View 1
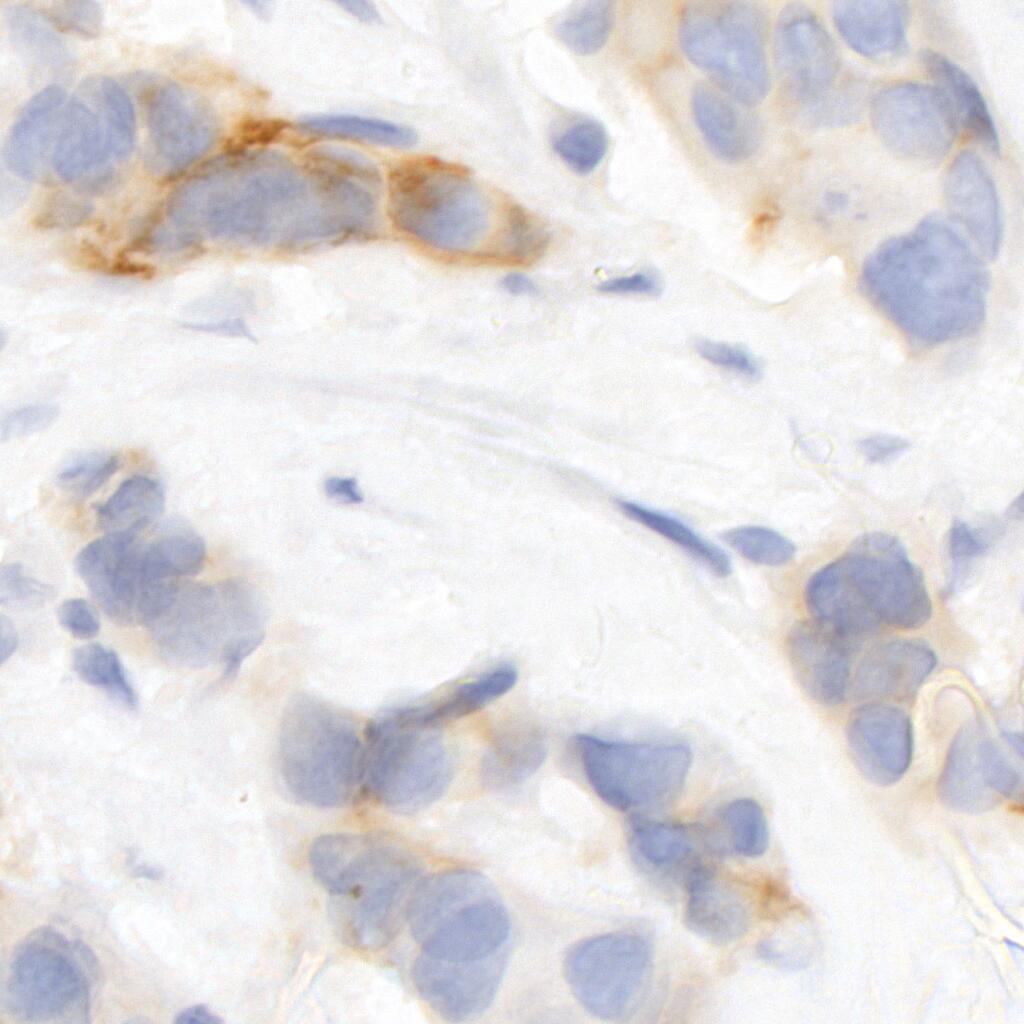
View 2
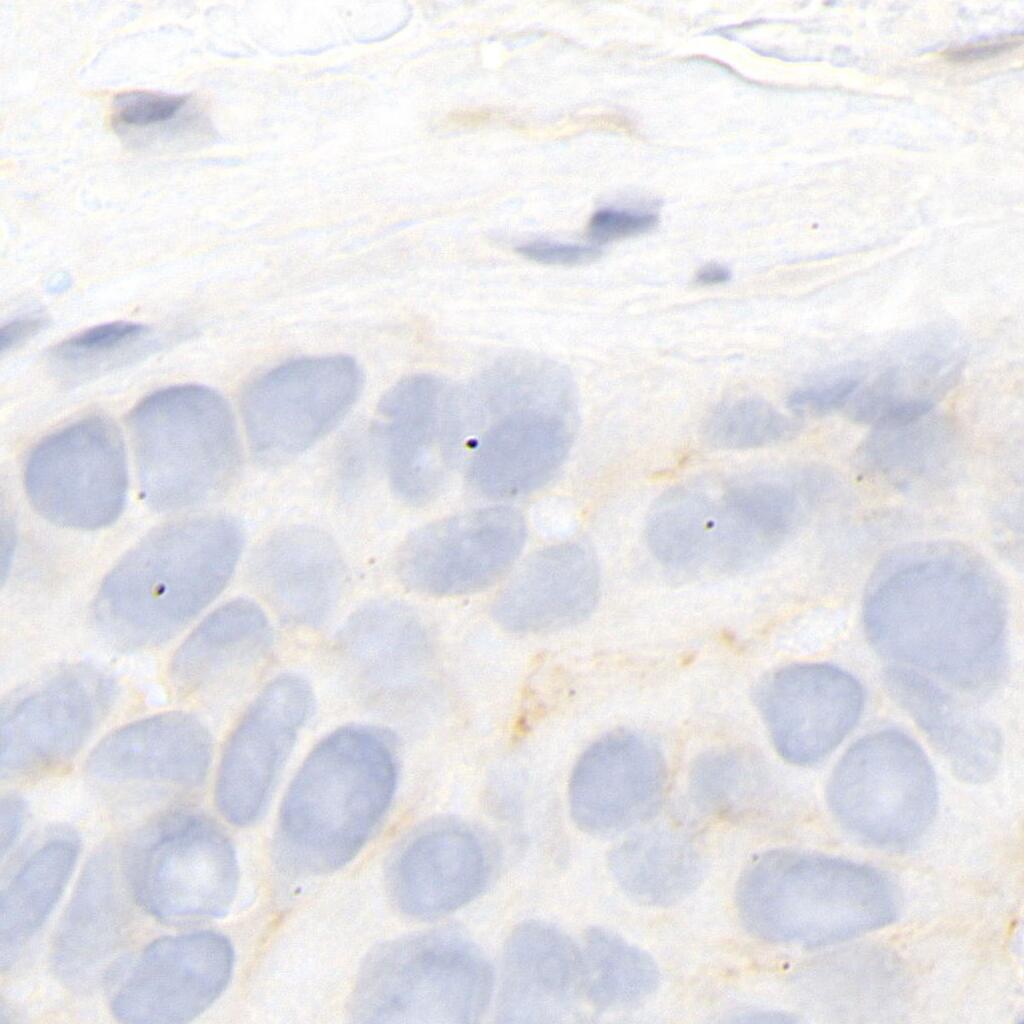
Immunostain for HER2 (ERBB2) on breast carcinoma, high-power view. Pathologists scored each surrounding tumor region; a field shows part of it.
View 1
The region scores 1+, which is negative.
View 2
The region is negative for HER2 by immunohistochemistry (score 0).